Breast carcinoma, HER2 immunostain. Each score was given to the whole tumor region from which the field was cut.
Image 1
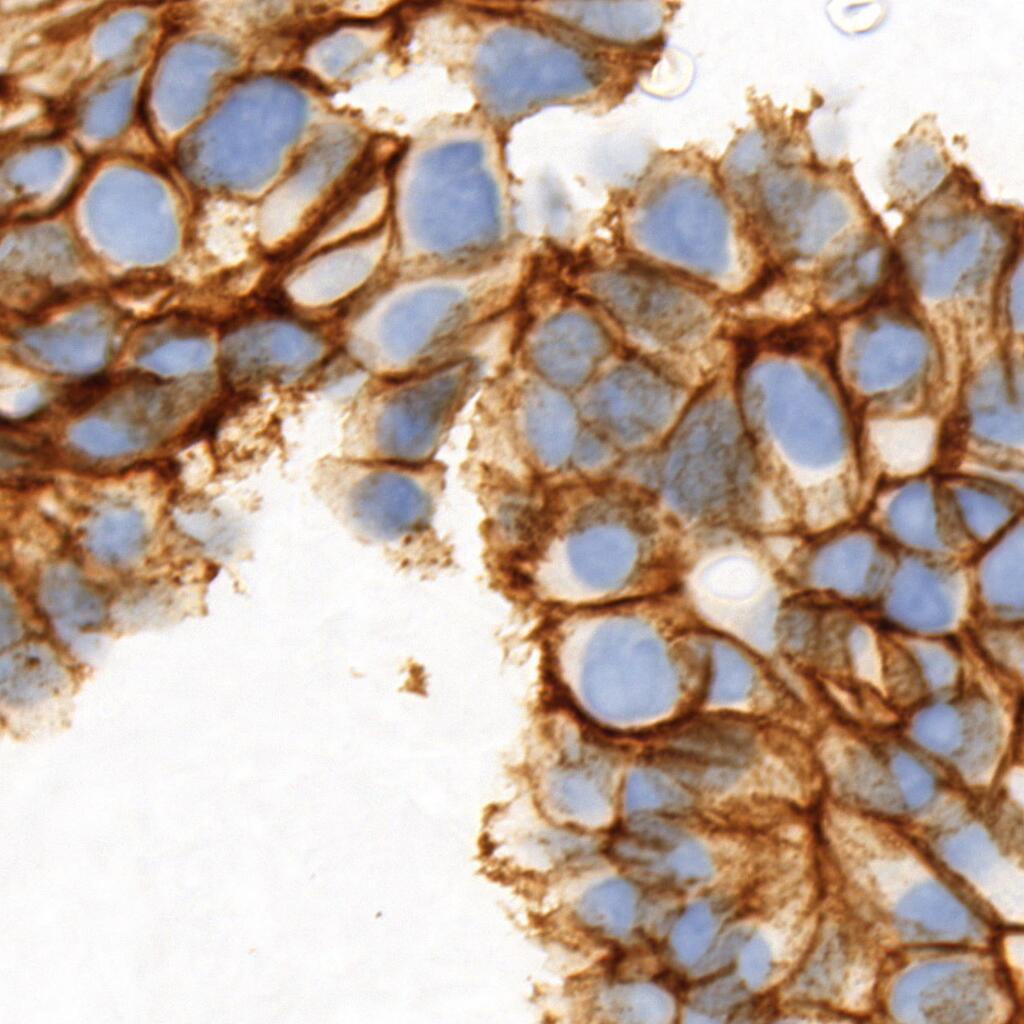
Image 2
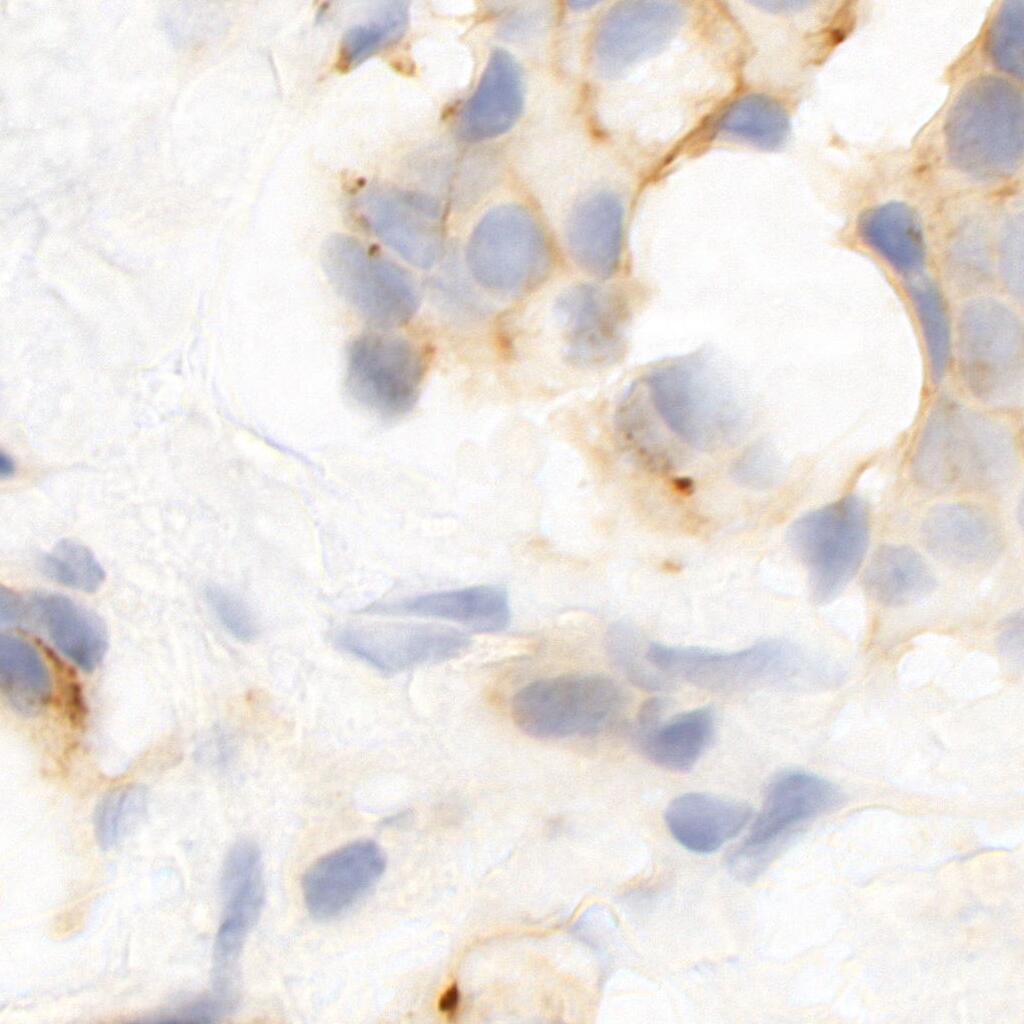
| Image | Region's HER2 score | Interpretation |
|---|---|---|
| 1 | 3+ | positive |
| 2 | 1+ | negative |